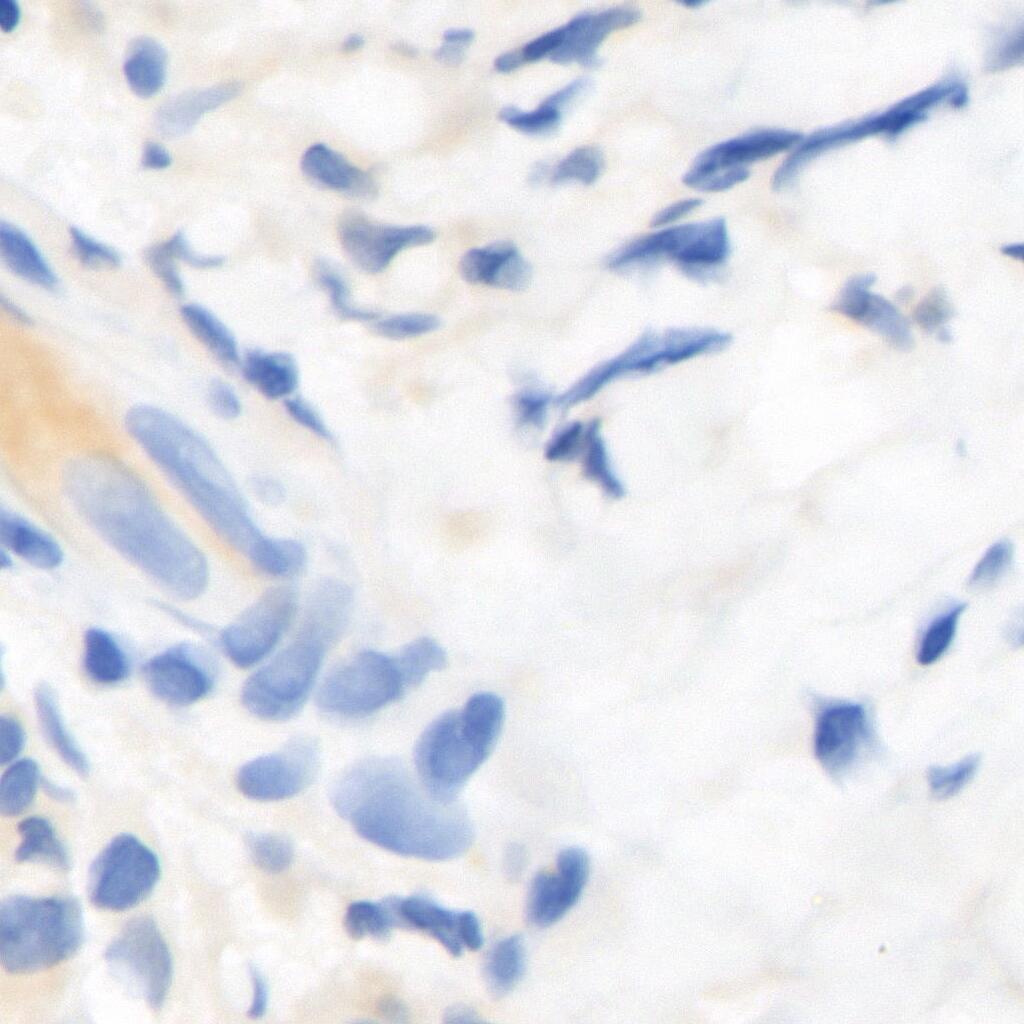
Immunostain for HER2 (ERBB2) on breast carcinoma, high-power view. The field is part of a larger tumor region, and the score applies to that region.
The region scores 0, which is negative.